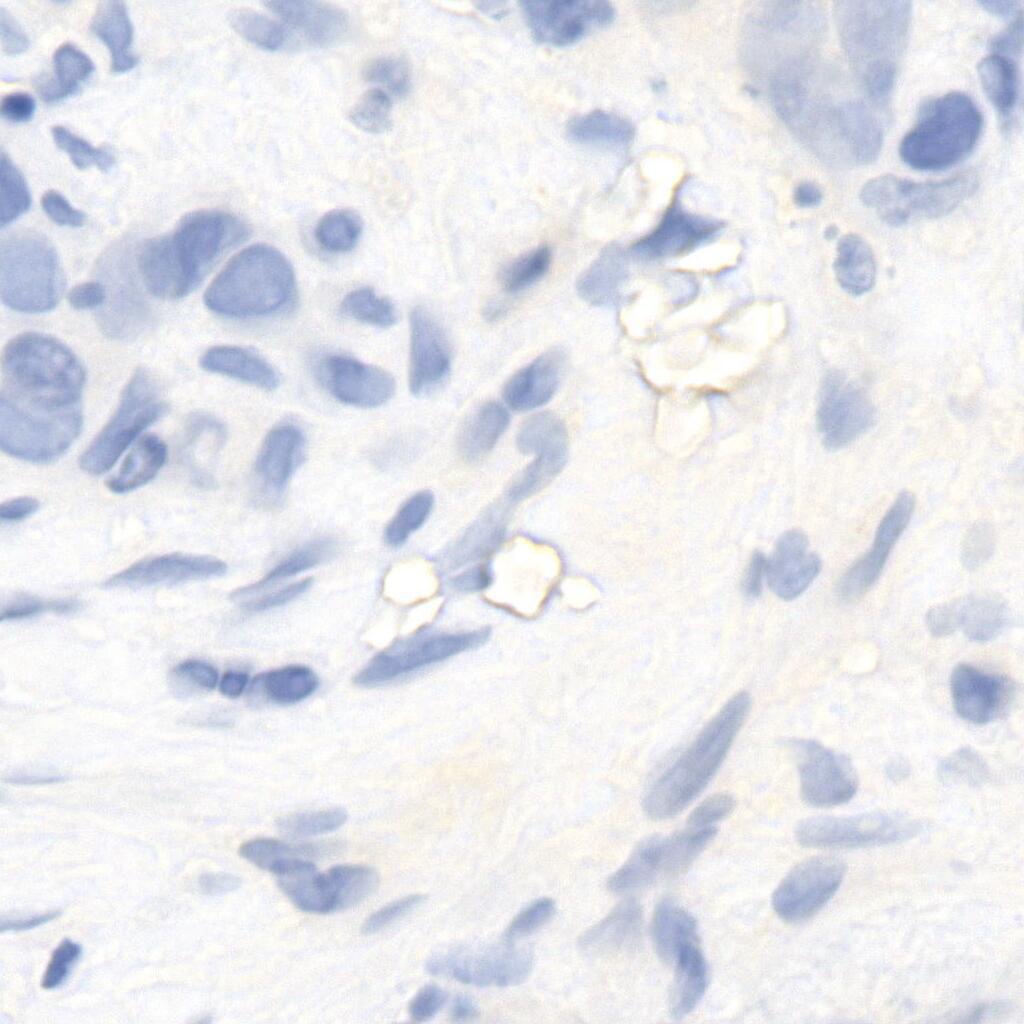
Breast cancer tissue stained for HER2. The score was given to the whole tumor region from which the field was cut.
HER2 score of the region: 0
Interpretation: negative